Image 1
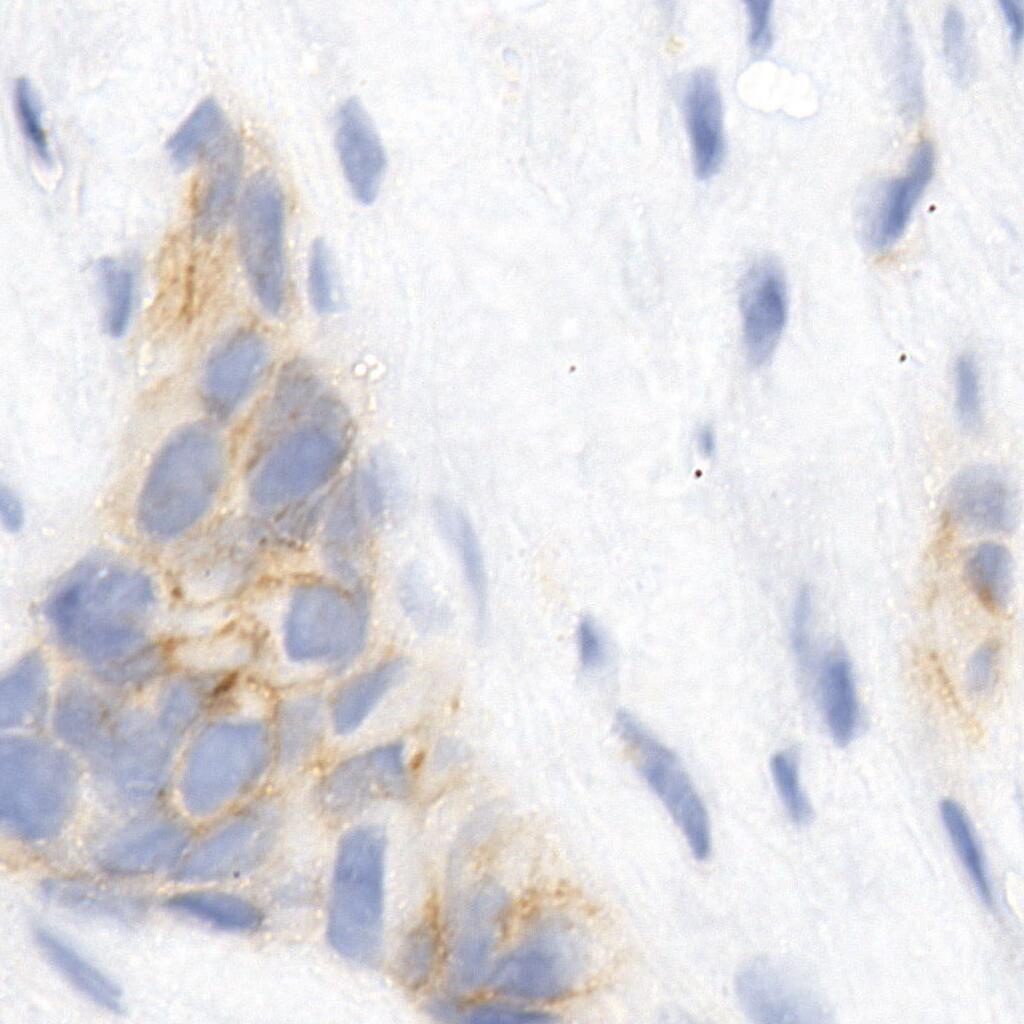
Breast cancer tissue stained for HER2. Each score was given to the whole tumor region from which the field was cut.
HER2 score of the region: 1+ (negative).
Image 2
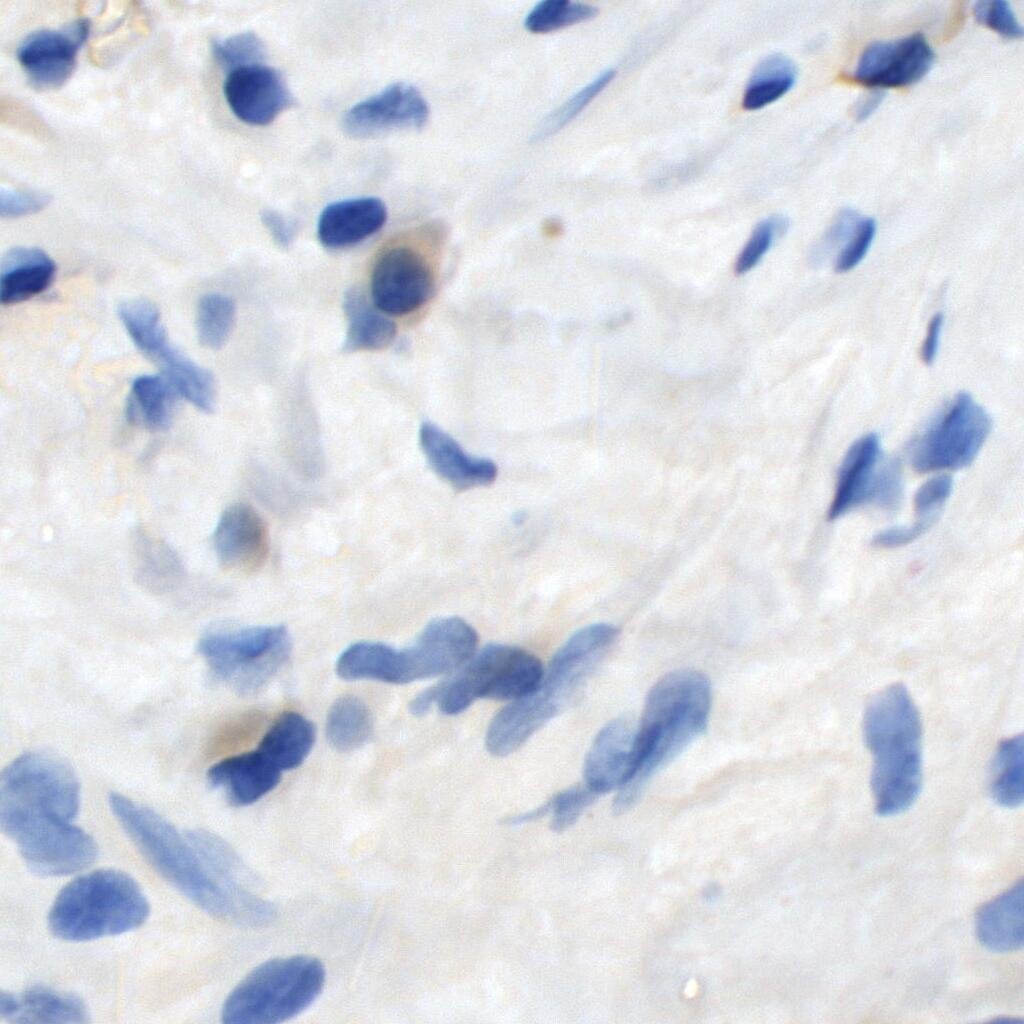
IHC score of the tumor region: 0, negative.
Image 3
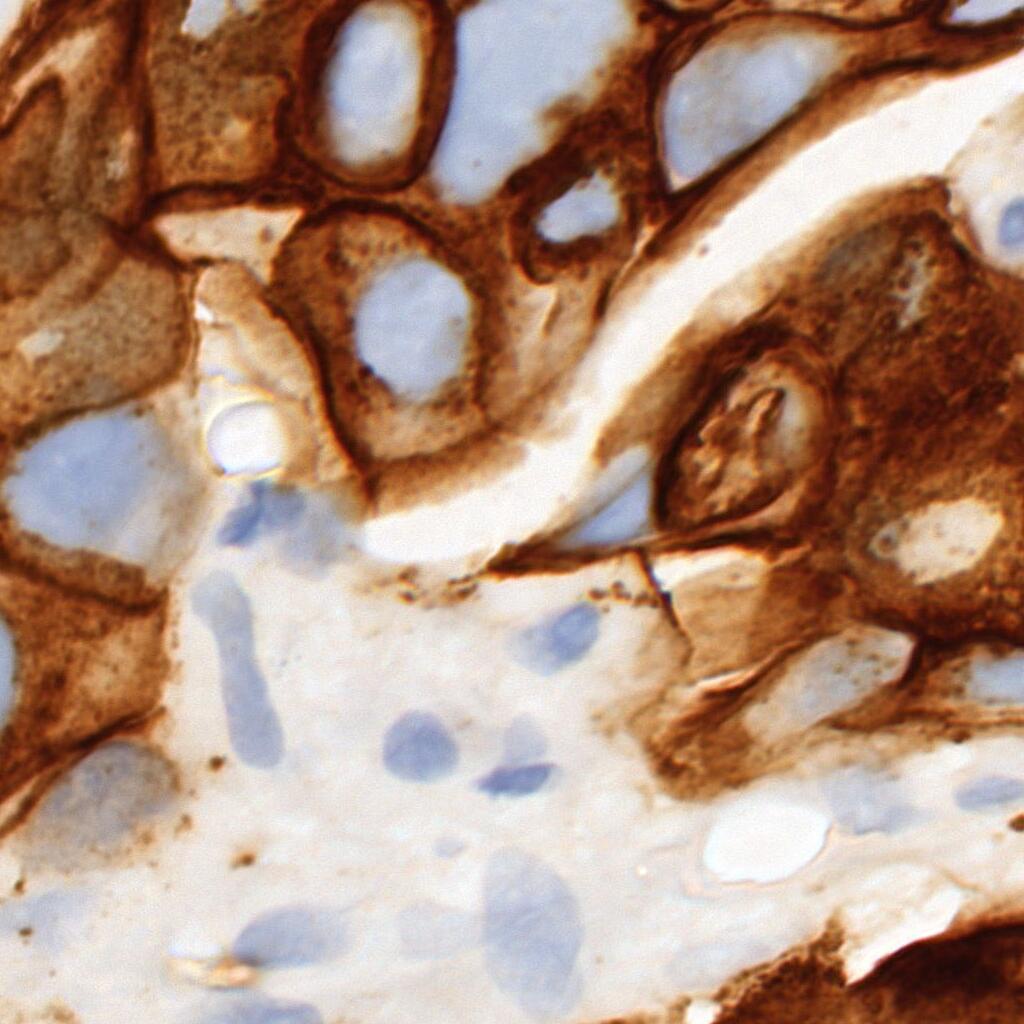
The region scores 3+, which is positive.
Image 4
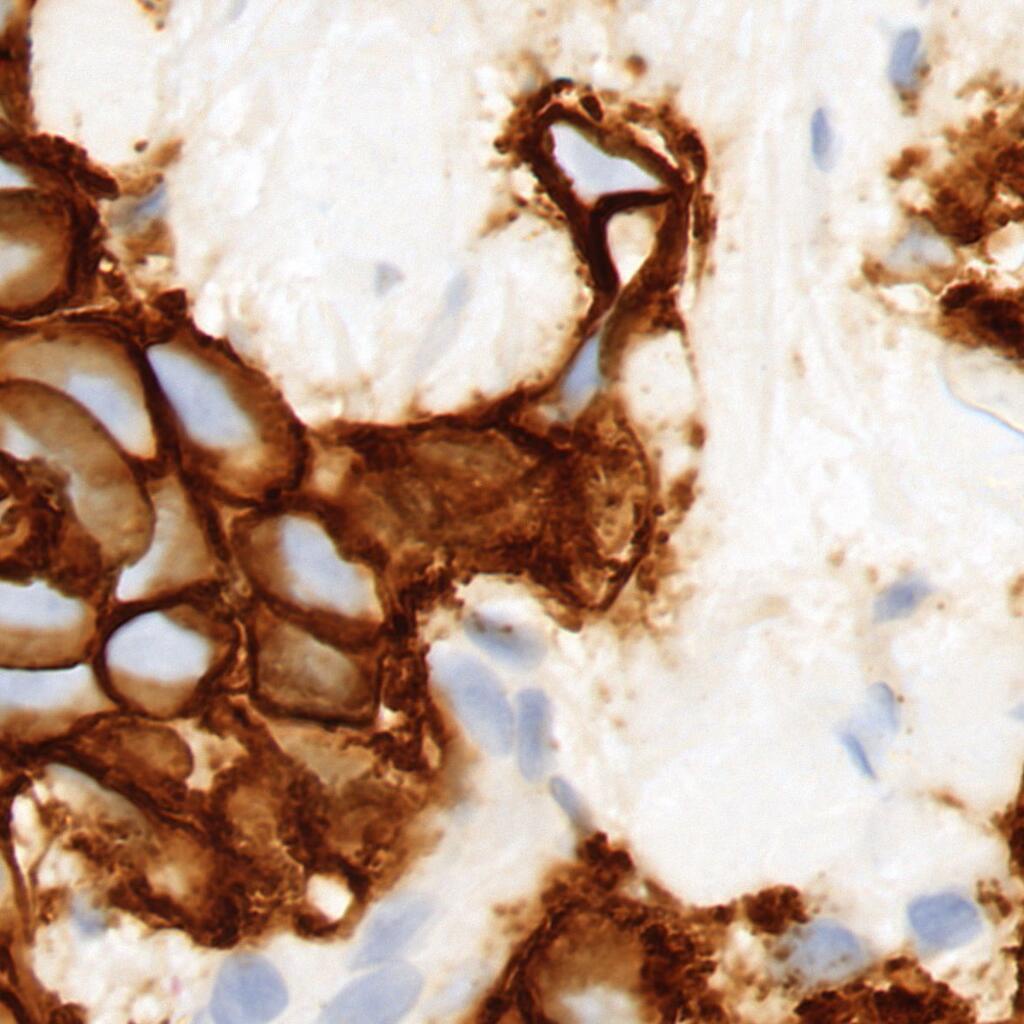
The region scores 3+, which is positive.